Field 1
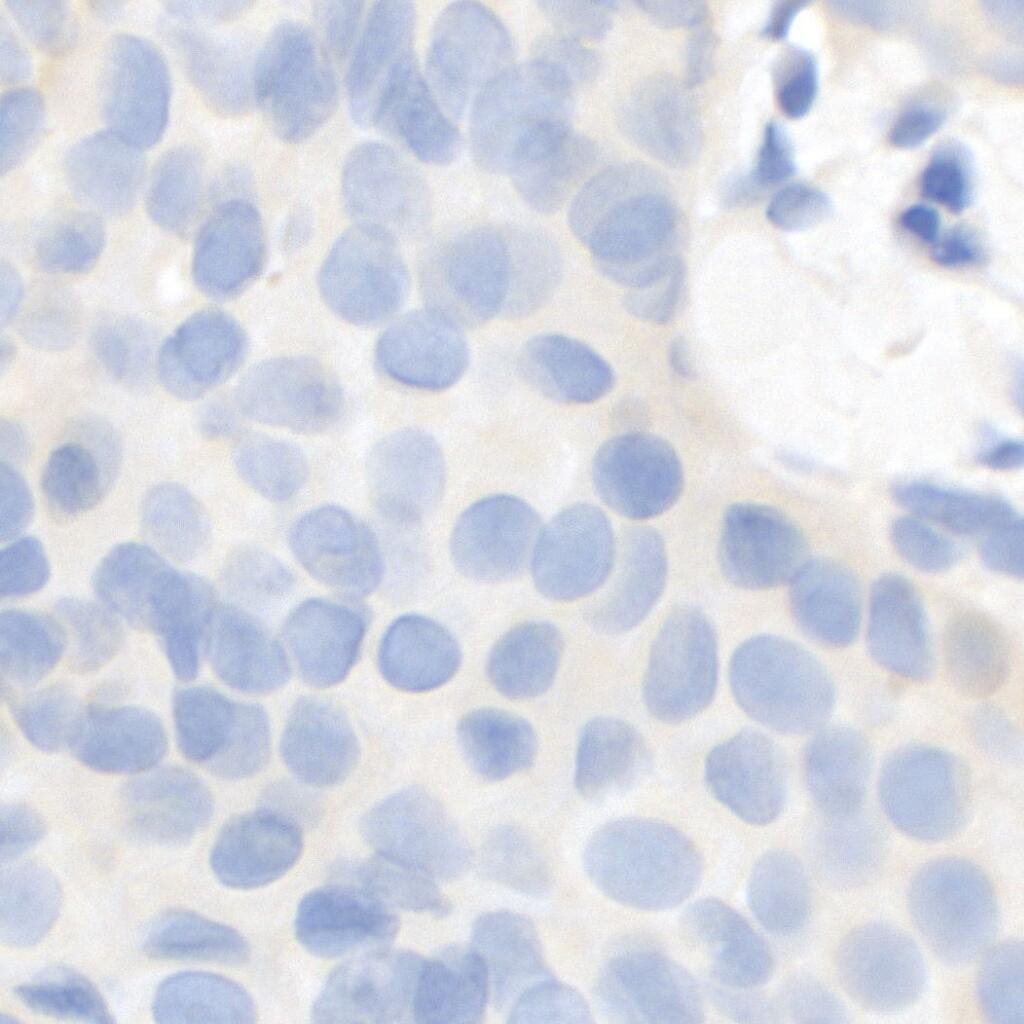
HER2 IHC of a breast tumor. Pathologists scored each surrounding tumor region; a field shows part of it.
HER2 score of the region: 0, negative.
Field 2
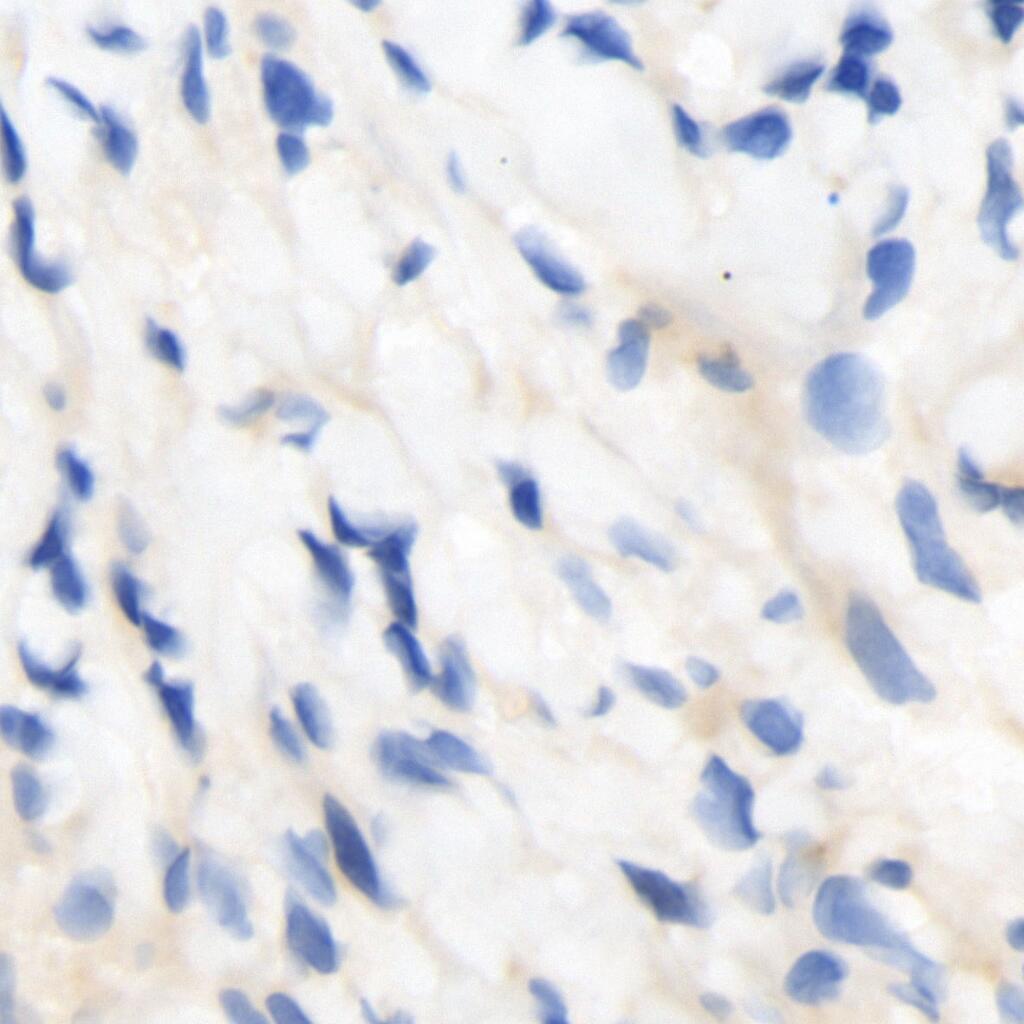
The region scores 0, which is negative.
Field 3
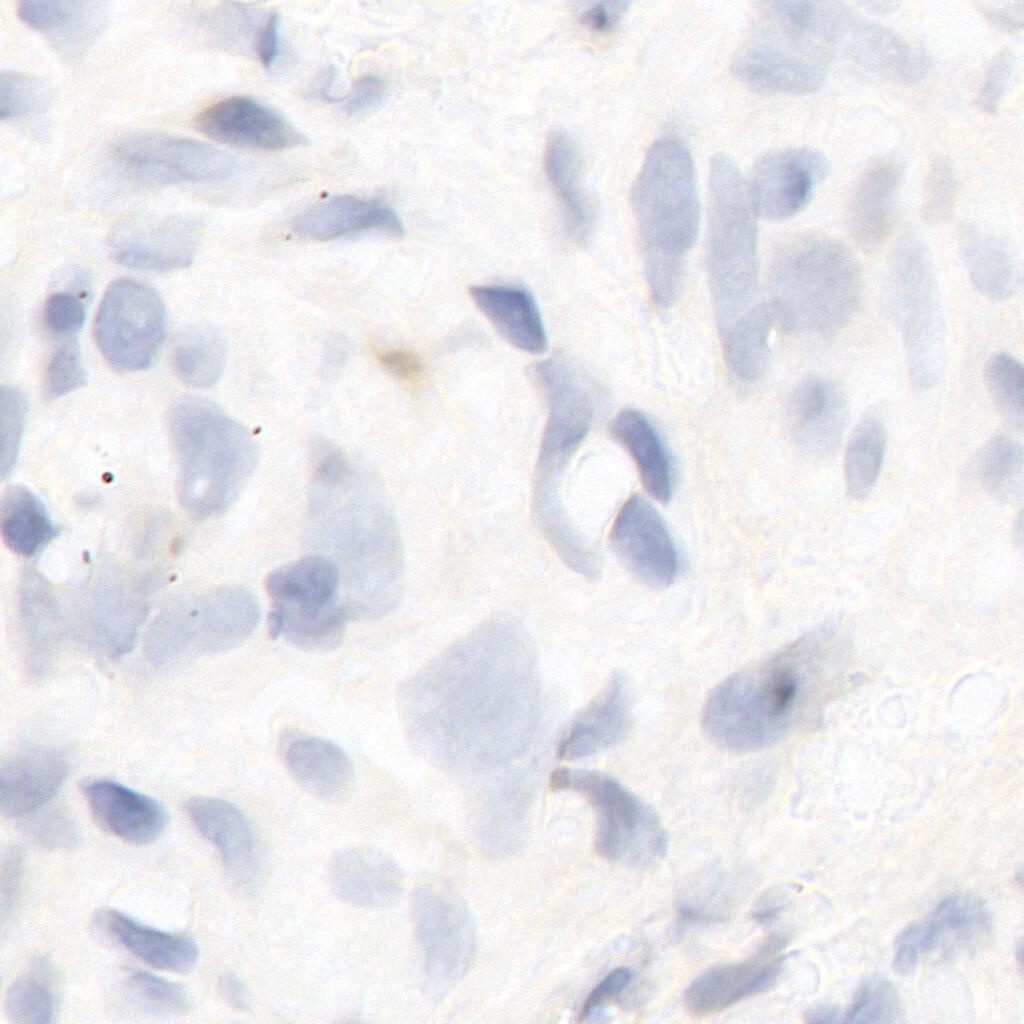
The region scores 0, which is negative.
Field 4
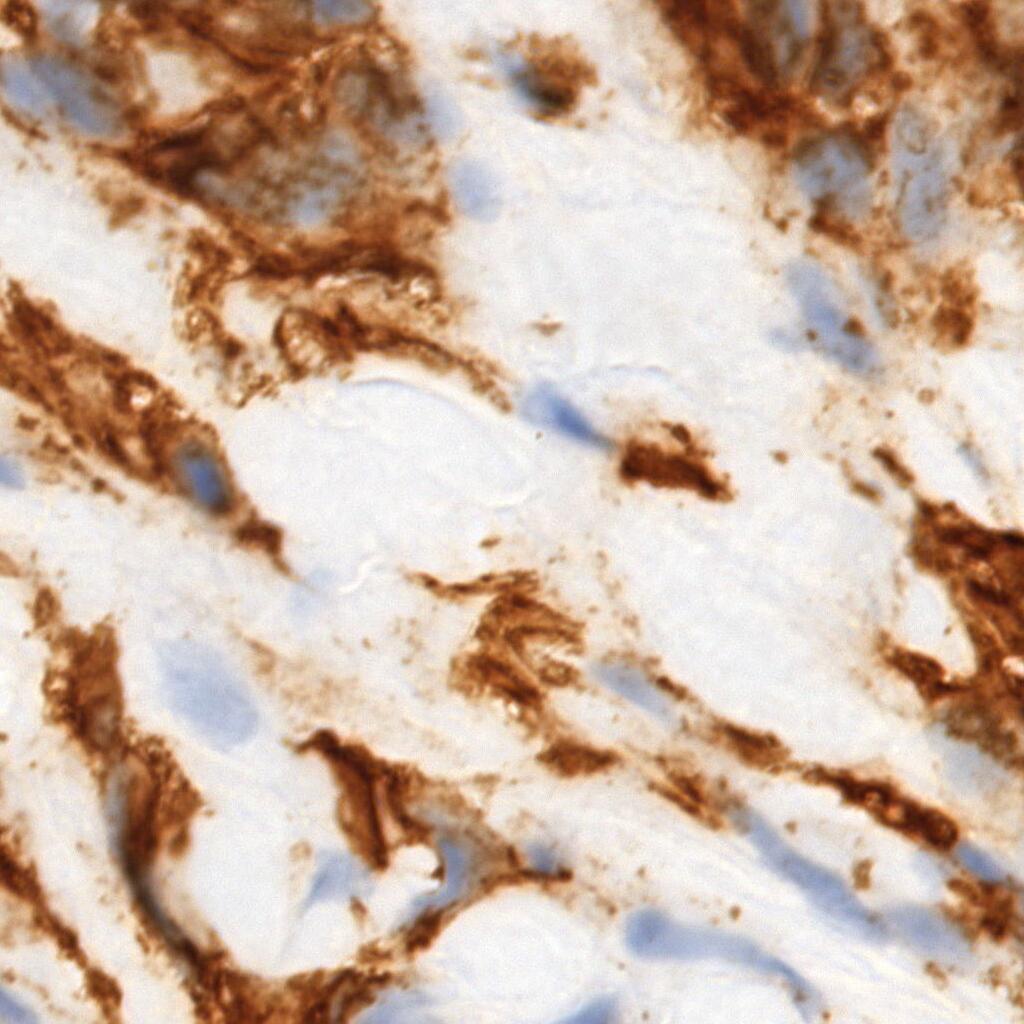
Region's HER2 IHC score: 3+ (positive).